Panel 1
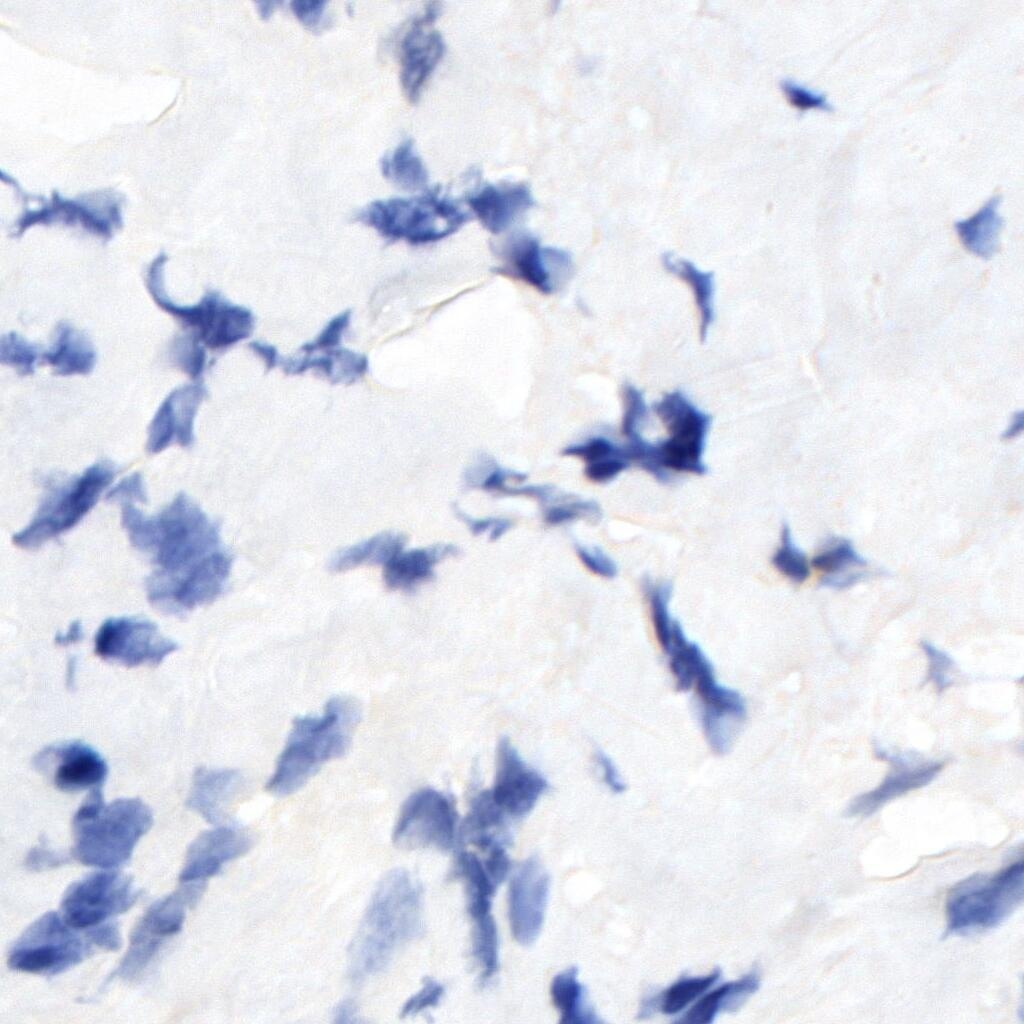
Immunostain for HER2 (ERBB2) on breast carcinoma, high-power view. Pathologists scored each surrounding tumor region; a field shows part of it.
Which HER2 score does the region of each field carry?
The region is negative for HER2 by immunohistochemistry (score 0).
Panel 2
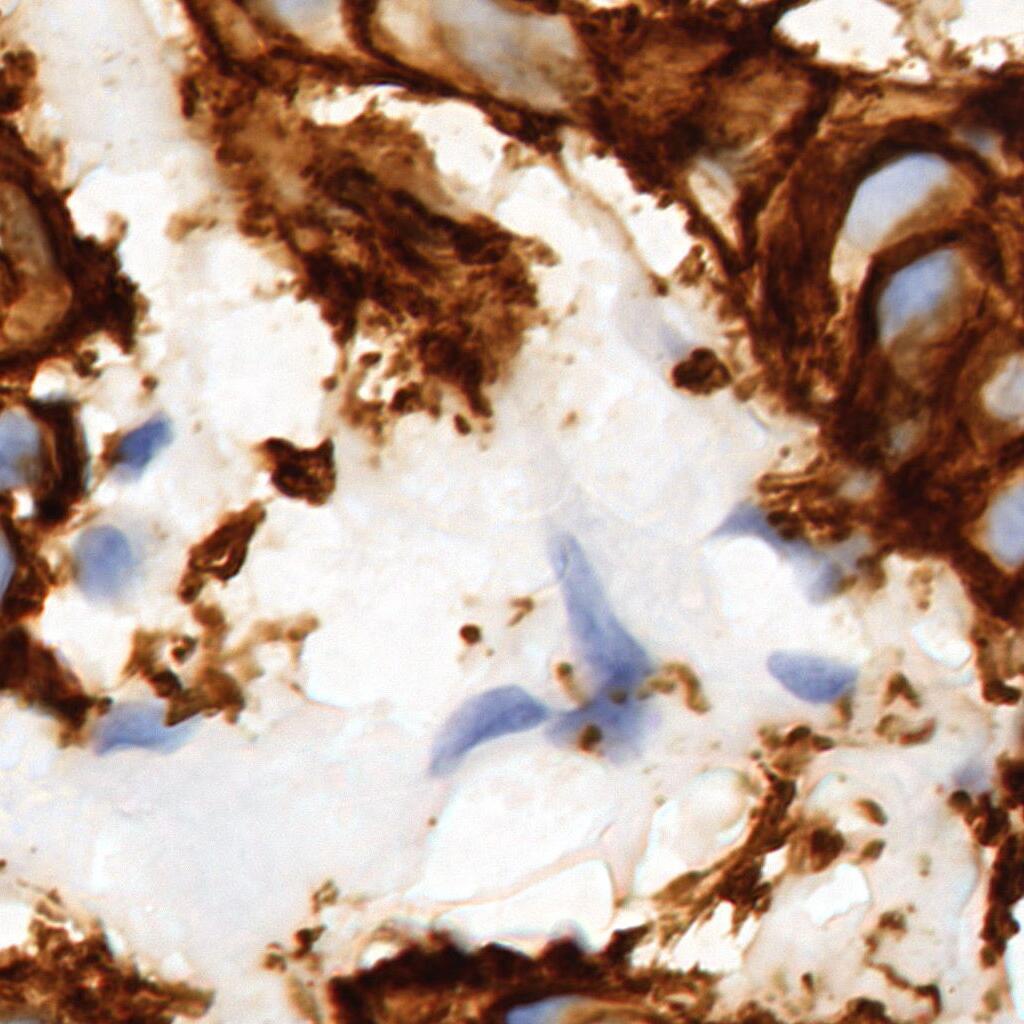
HER2 score of the region: 3+, positive. This score means intense, complete circumferential membrane staining in over 10% of tumor cells.
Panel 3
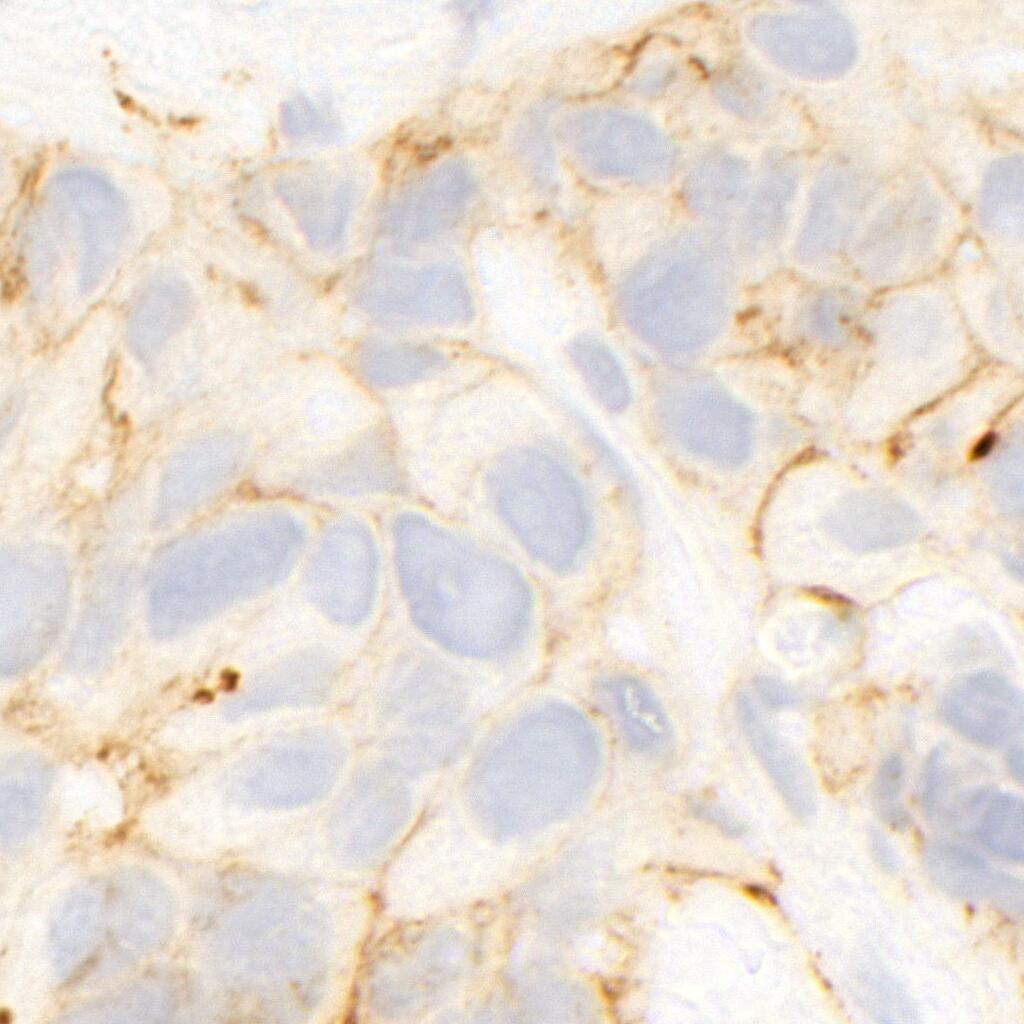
The region scores 1+, which is negative.